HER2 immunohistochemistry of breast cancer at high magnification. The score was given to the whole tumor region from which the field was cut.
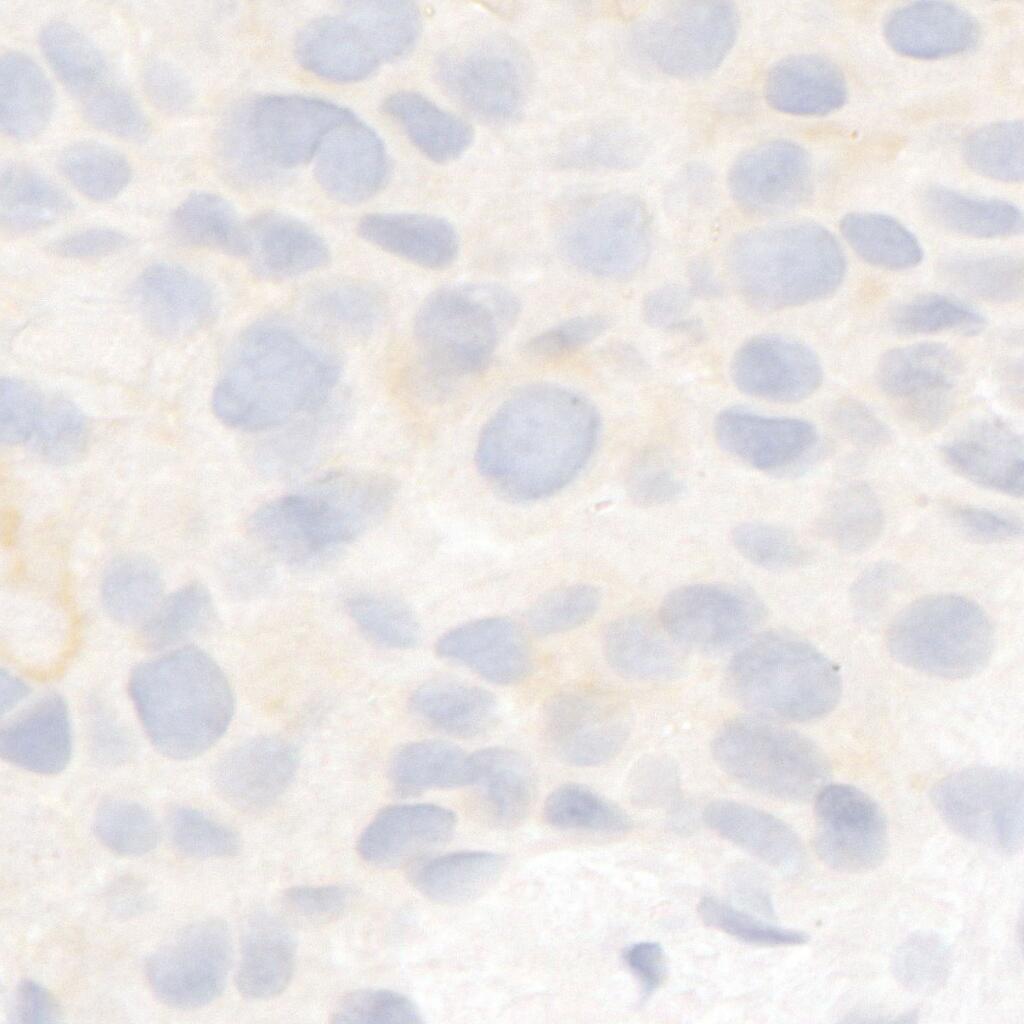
Region's HER2 IHC score: 0
Interpretation: negative